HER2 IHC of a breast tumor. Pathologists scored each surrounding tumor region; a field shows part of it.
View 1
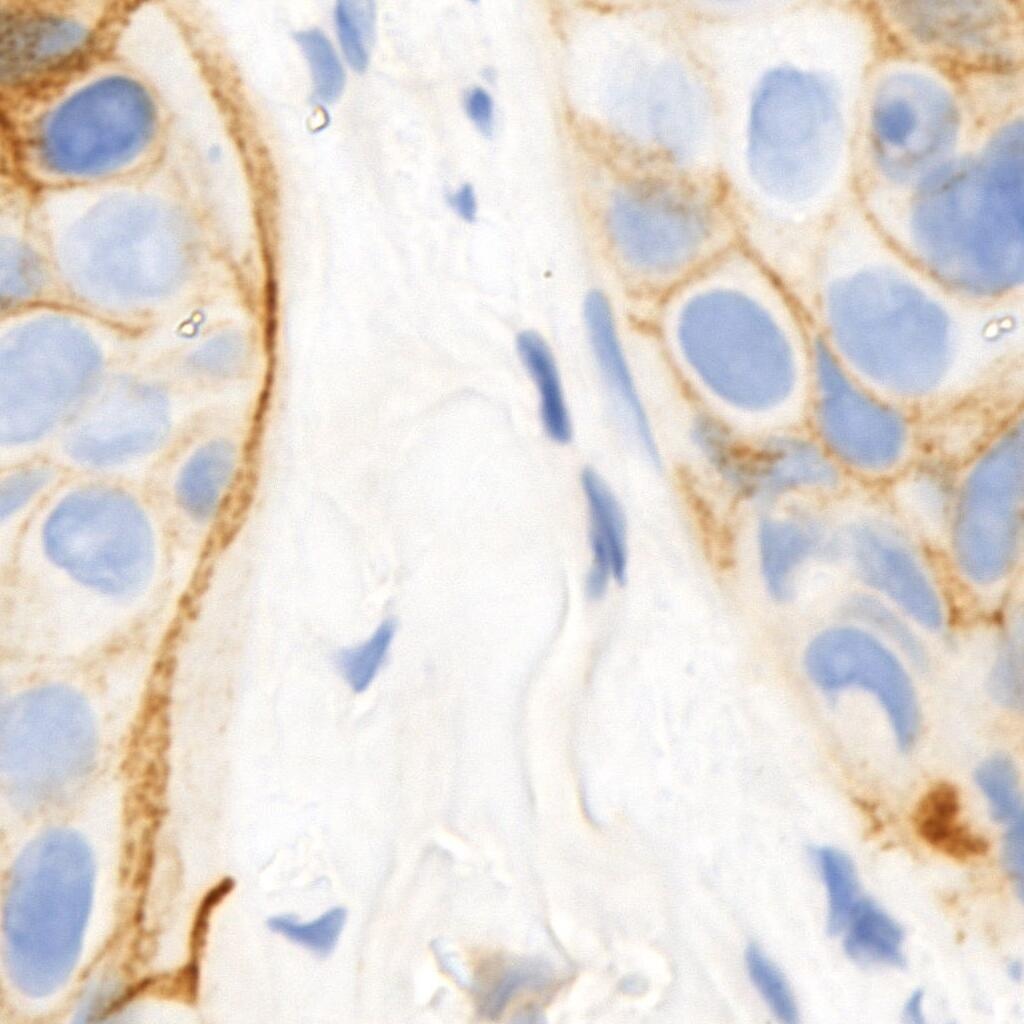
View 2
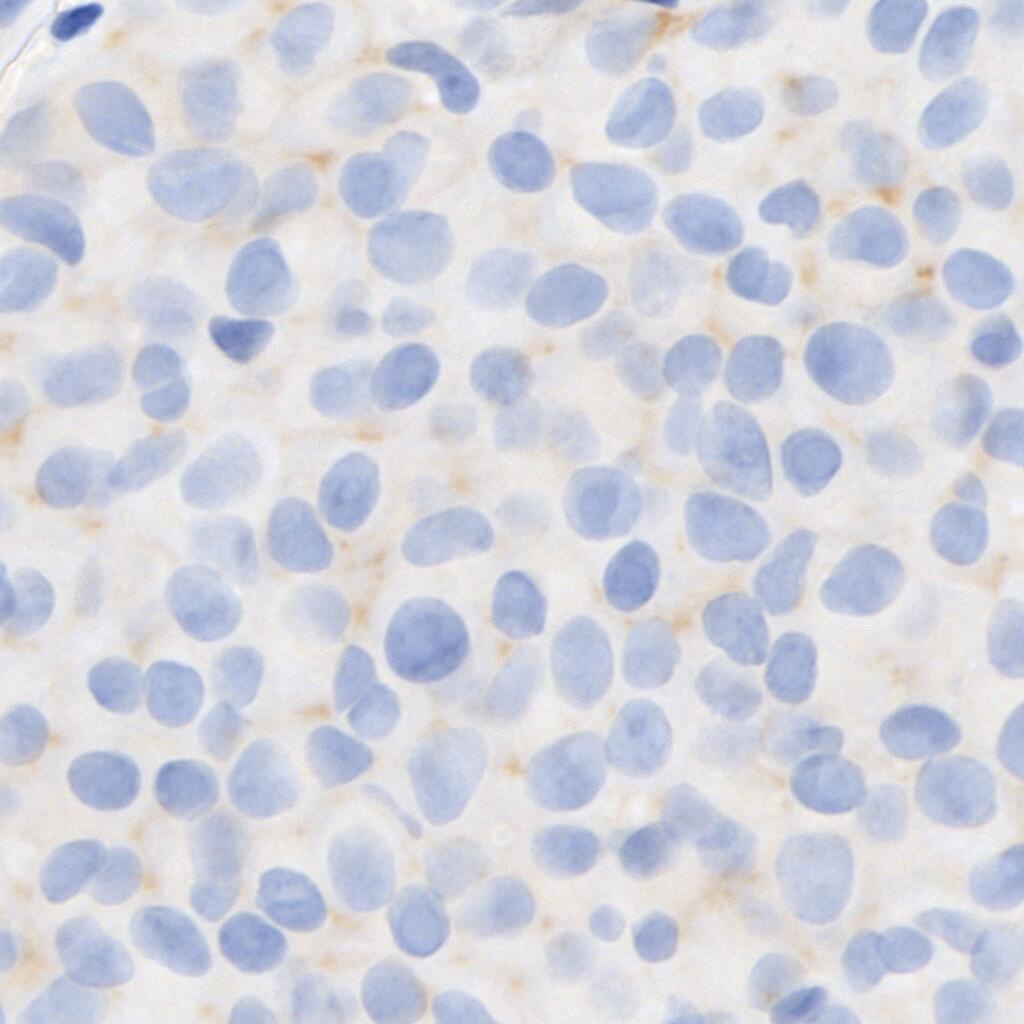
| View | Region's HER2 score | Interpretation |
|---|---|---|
| 1 | 2+ | equivocal |
| 2 | 0 | negative |